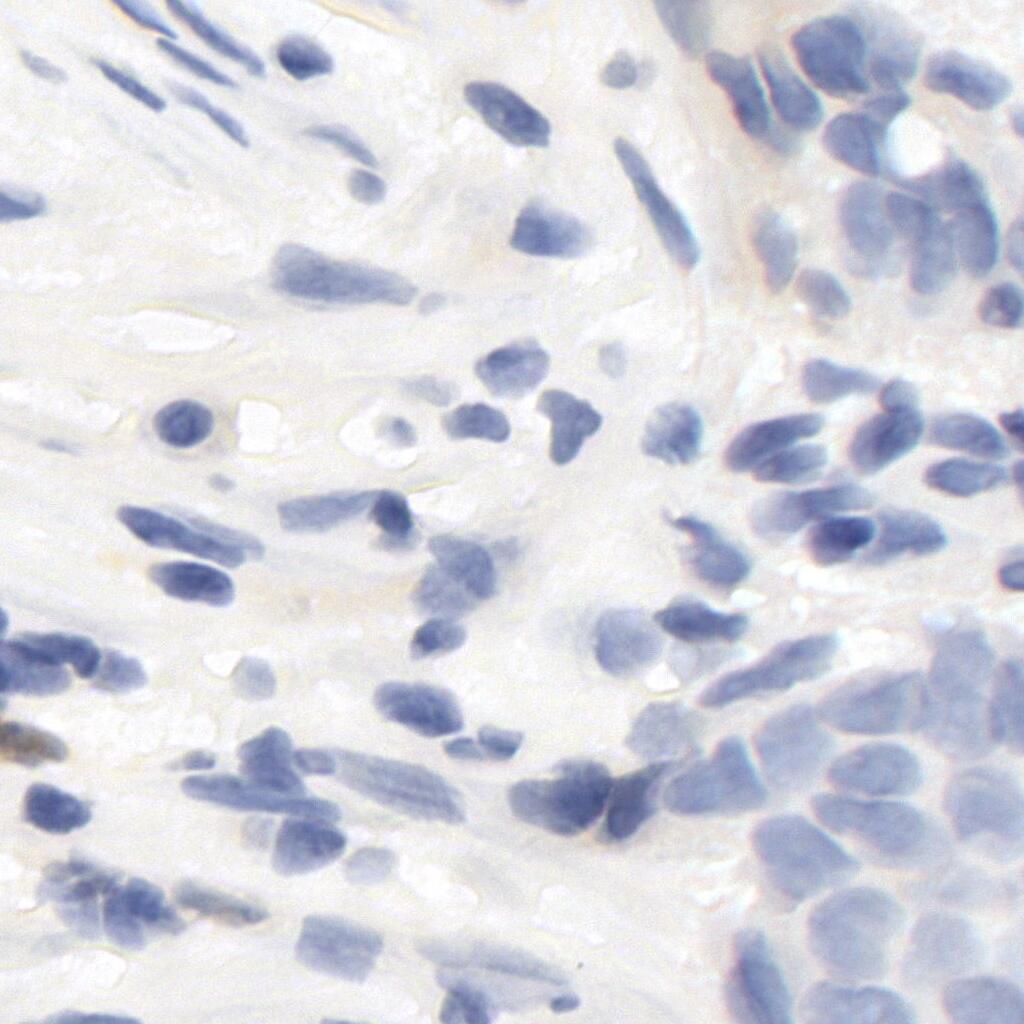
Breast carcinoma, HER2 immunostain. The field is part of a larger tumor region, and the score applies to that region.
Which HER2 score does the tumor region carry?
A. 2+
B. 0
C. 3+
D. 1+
B. 0